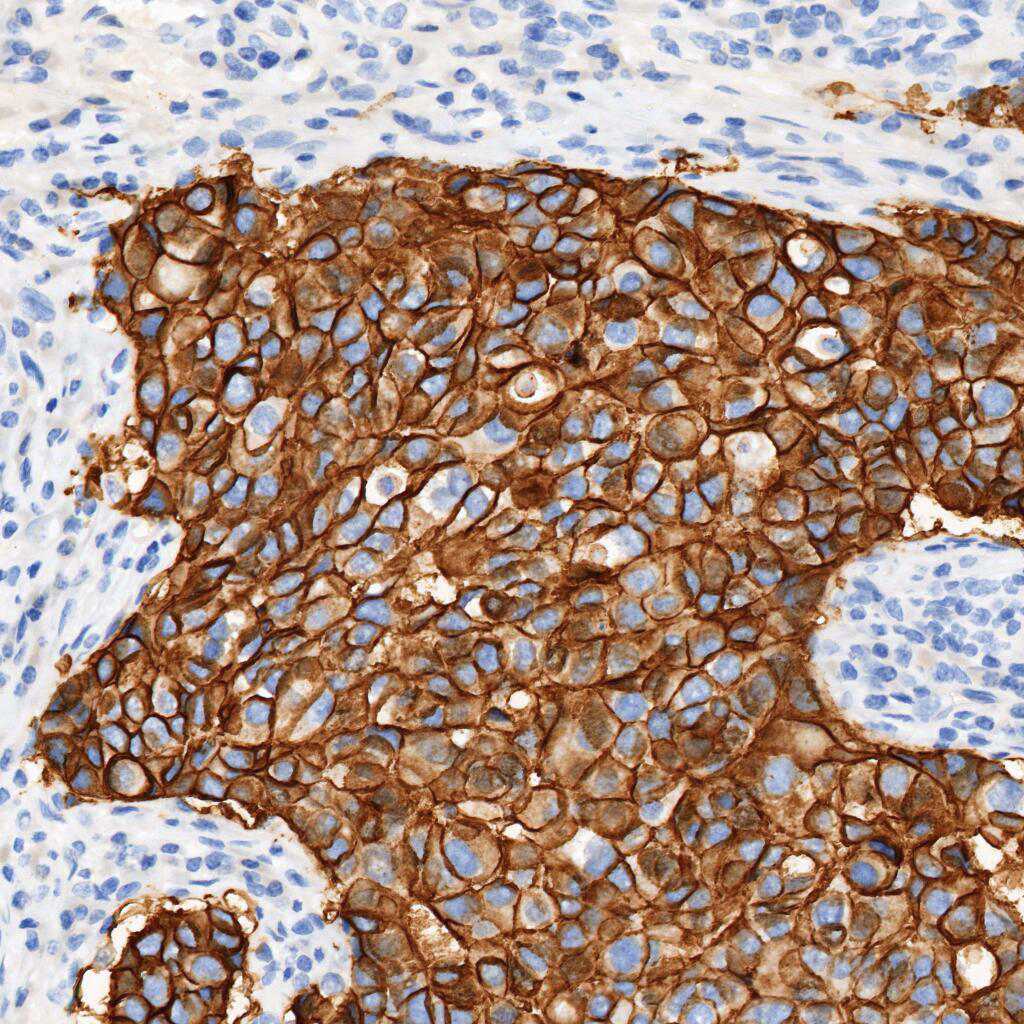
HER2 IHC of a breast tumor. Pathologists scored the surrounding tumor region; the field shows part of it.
HER2 score of the region: 3+, positive. One field does not decide a patient's score, which is read over all tumor cells in the specimen.